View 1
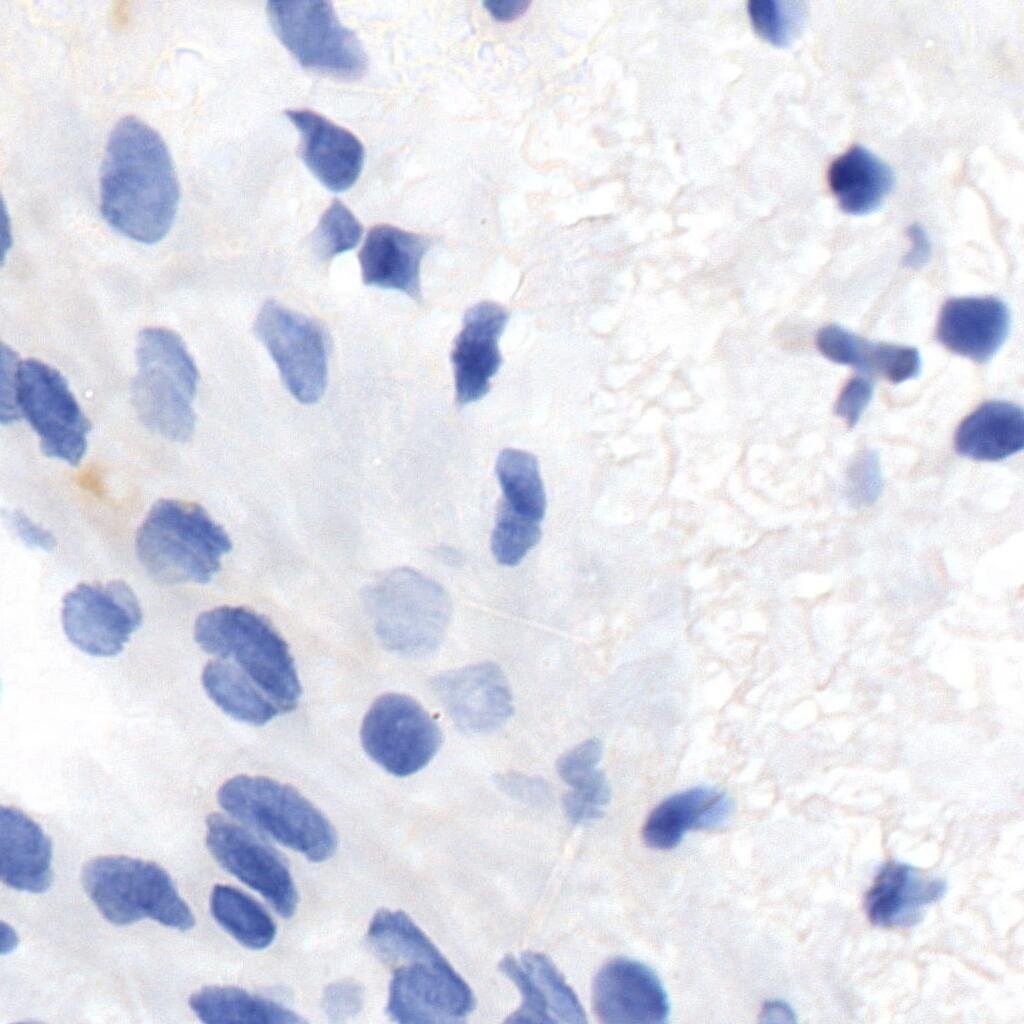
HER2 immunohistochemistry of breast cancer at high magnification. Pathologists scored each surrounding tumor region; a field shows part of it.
{"region_her2_ihc_score": "0", "interpretation": "negative"}
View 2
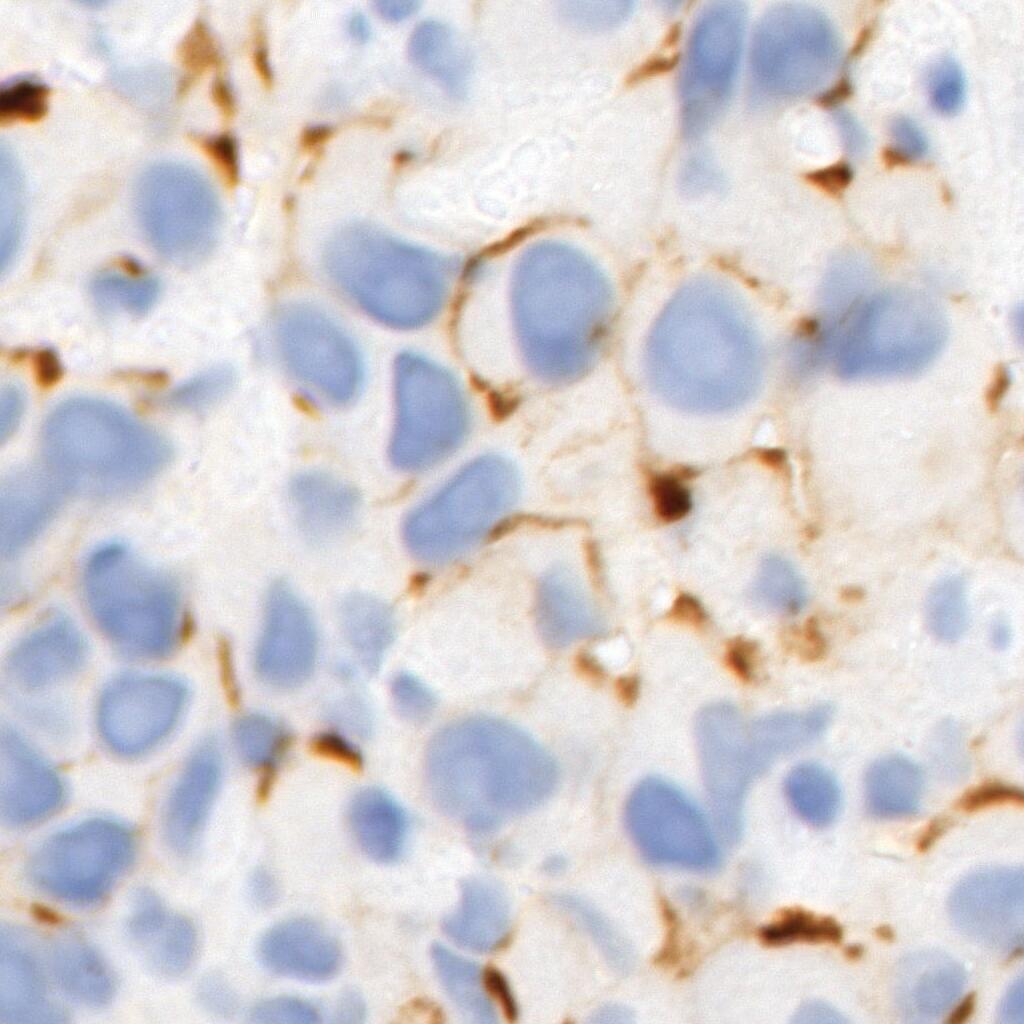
{"region_her2_score": "1+", "interpretation": "negative"}